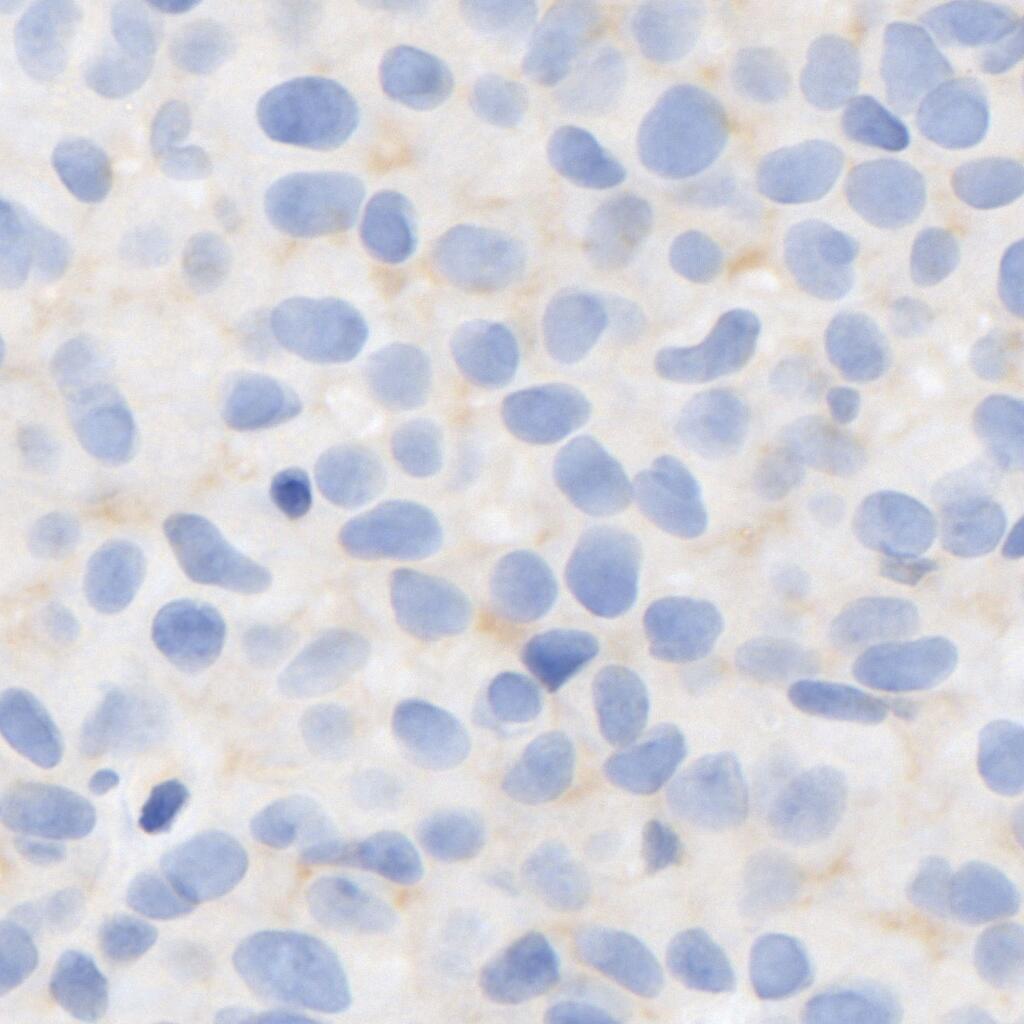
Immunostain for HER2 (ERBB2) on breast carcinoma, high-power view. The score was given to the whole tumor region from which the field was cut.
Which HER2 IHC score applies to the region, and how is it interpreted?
The region scores 0, which is negative.